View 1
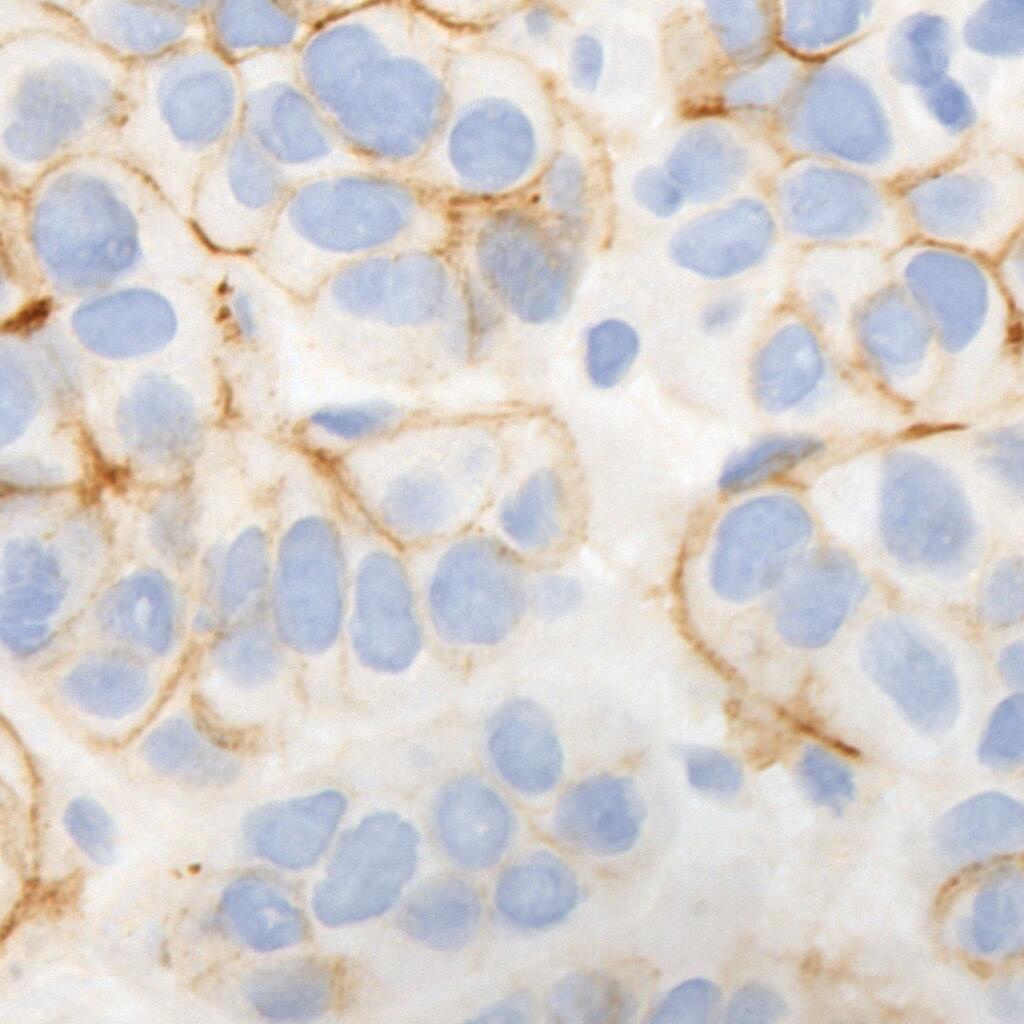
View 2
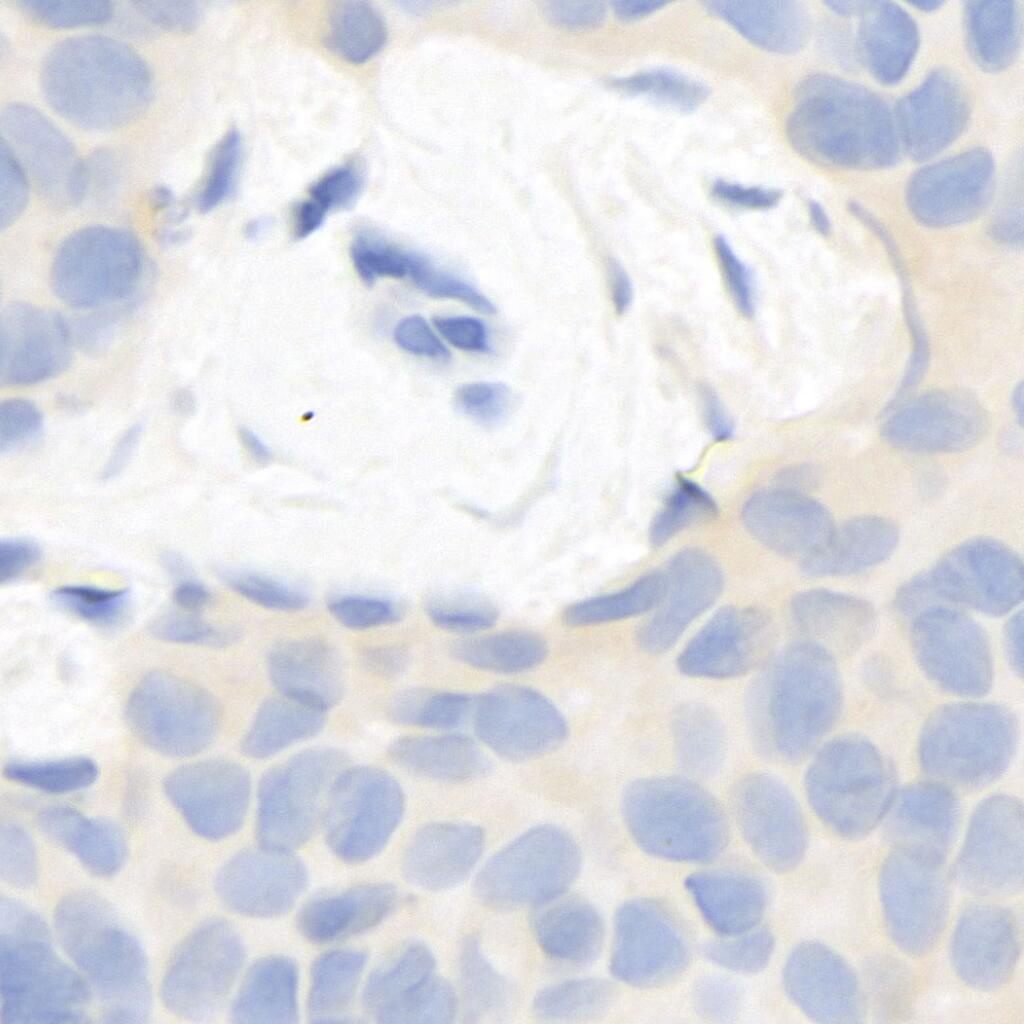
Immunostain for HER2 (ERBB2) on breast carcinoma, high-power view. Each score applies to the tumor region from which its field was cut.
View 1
The region is negative for HER2 by immunohistochemistry (score 1+).
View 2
IHC score of the tumor region: 0 (negative).